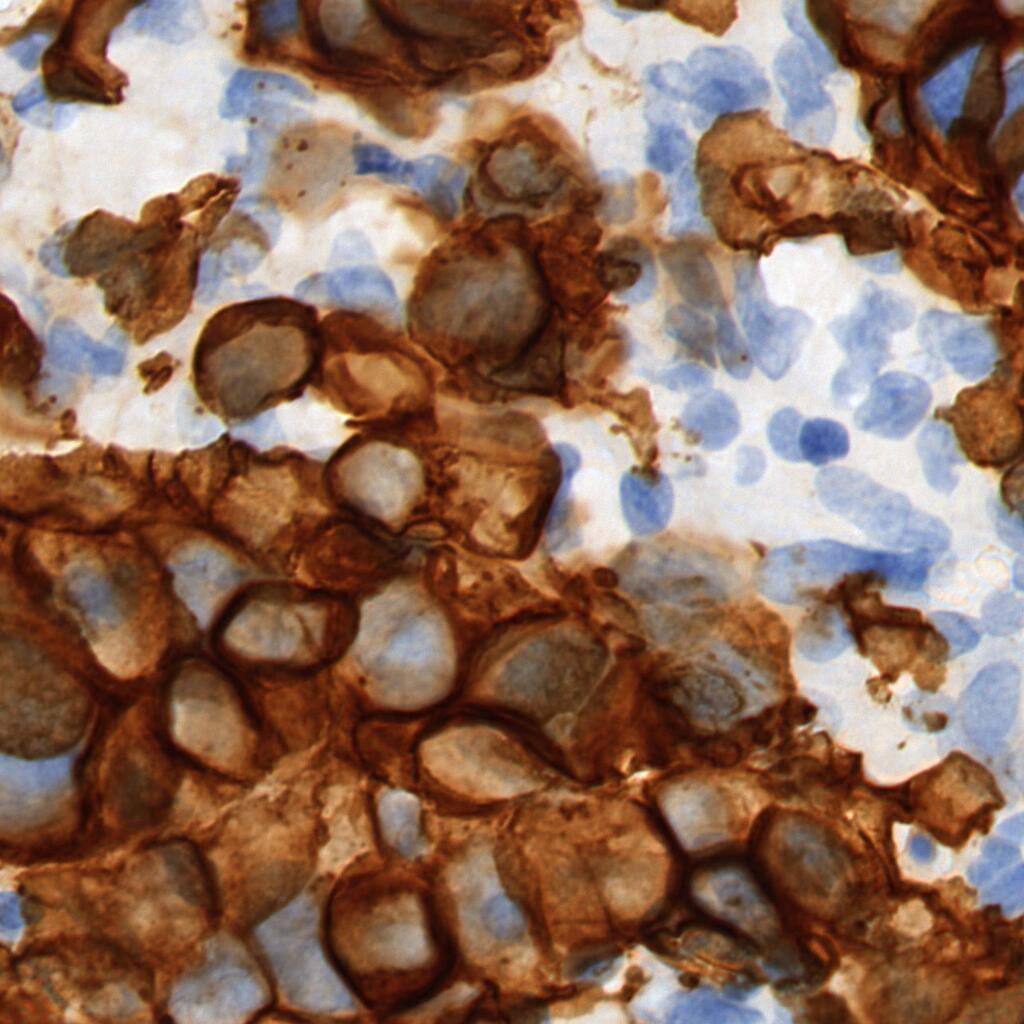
Breast carcinoma, HER2 immunostain.
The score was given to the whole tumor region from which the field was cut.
The region is positive for HER2 by immunohistochemistry (score 3+).